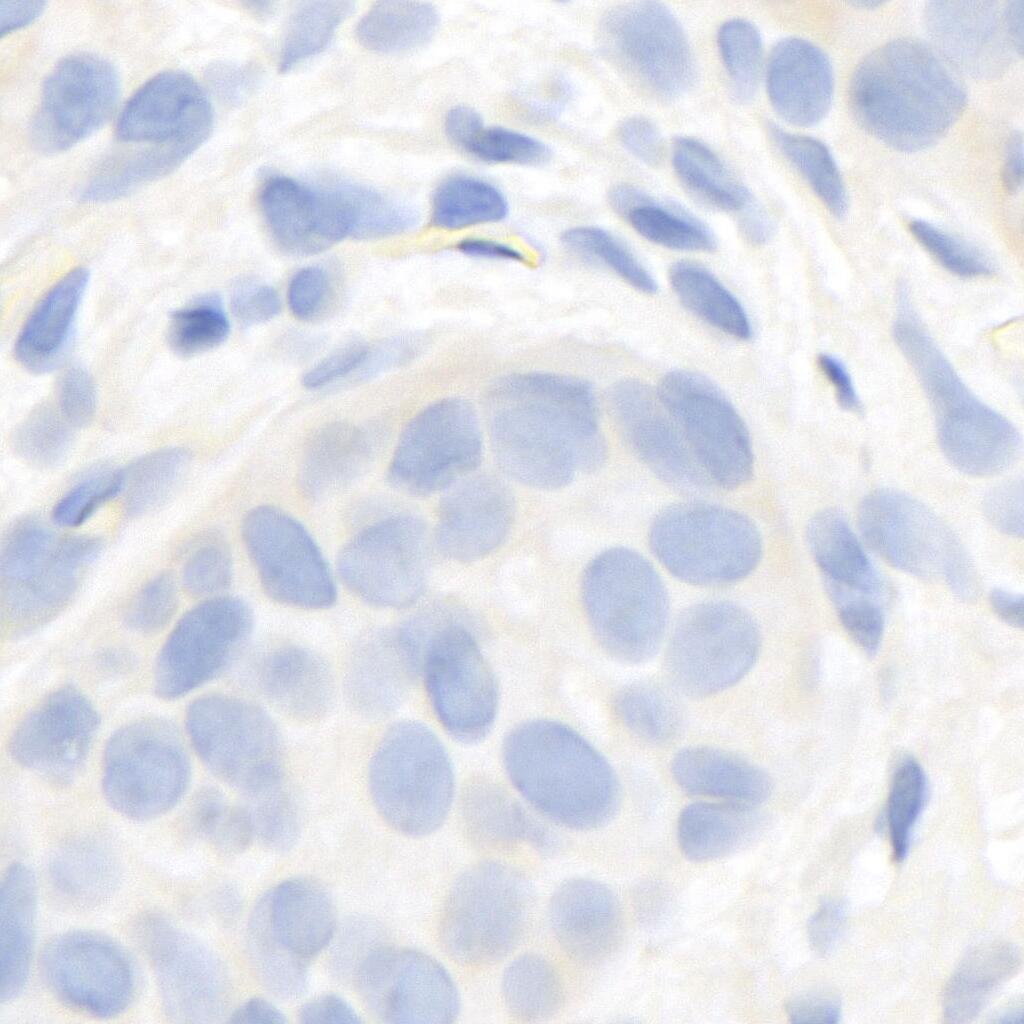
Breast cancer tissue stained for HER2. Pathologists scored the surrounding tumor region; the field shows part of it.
IHC score of the tumor region: 0
Interpretation: negative